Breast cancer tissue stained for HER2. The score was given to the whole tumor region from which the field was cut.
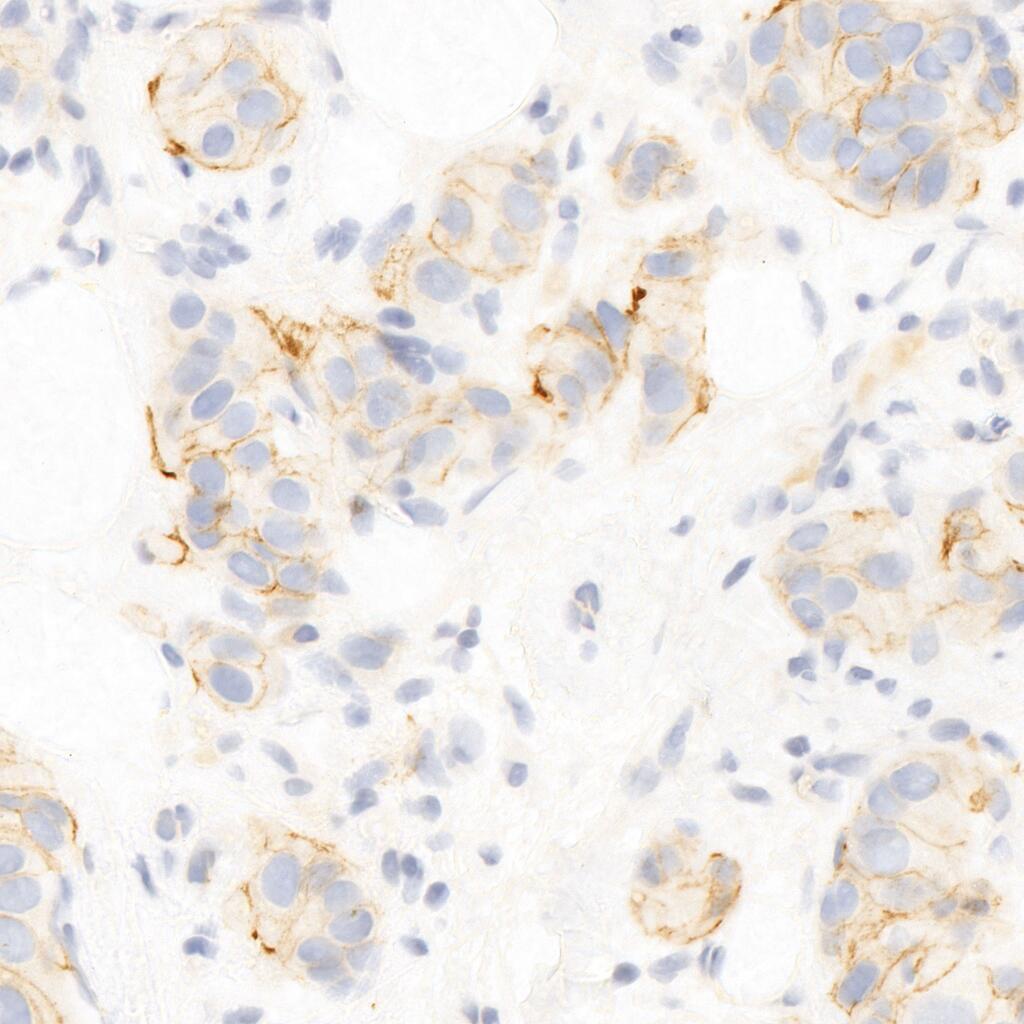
IHC score of the tumor region: 1+
Interpretation: negative